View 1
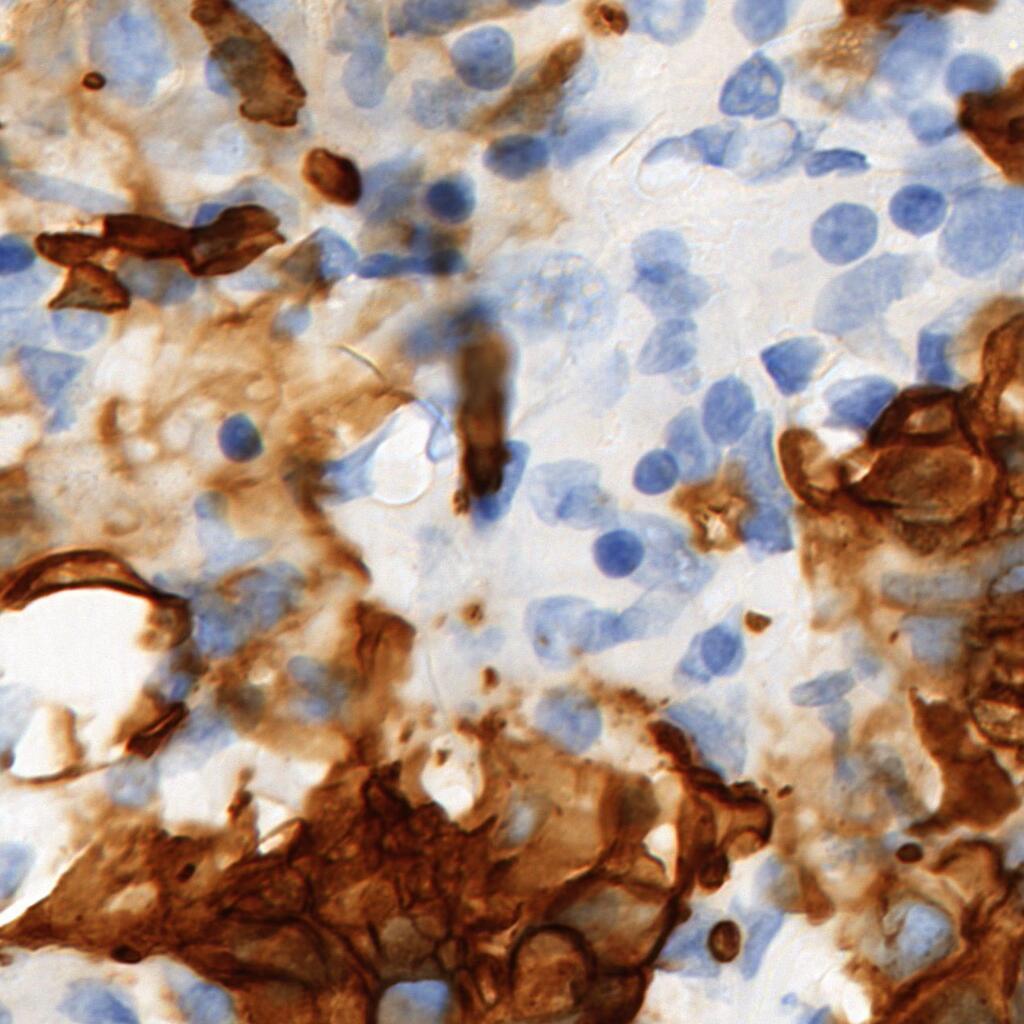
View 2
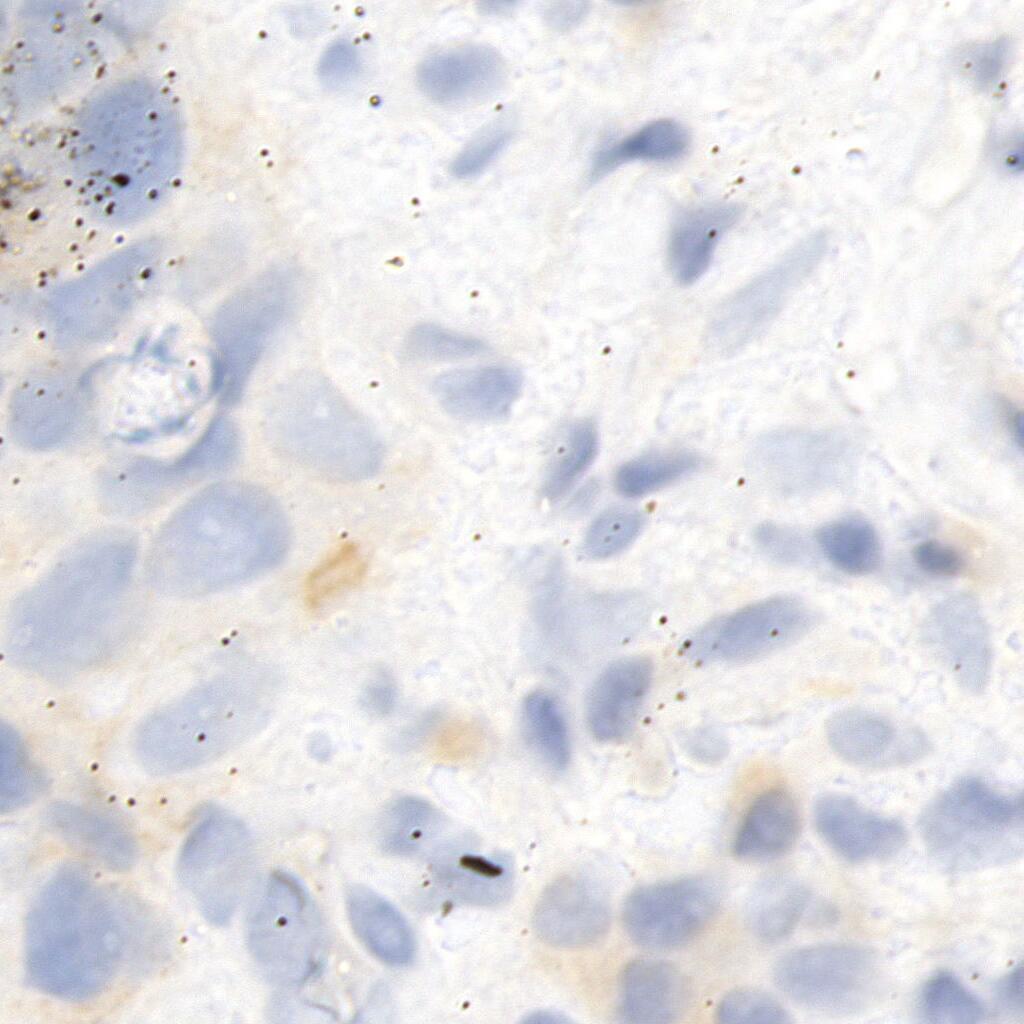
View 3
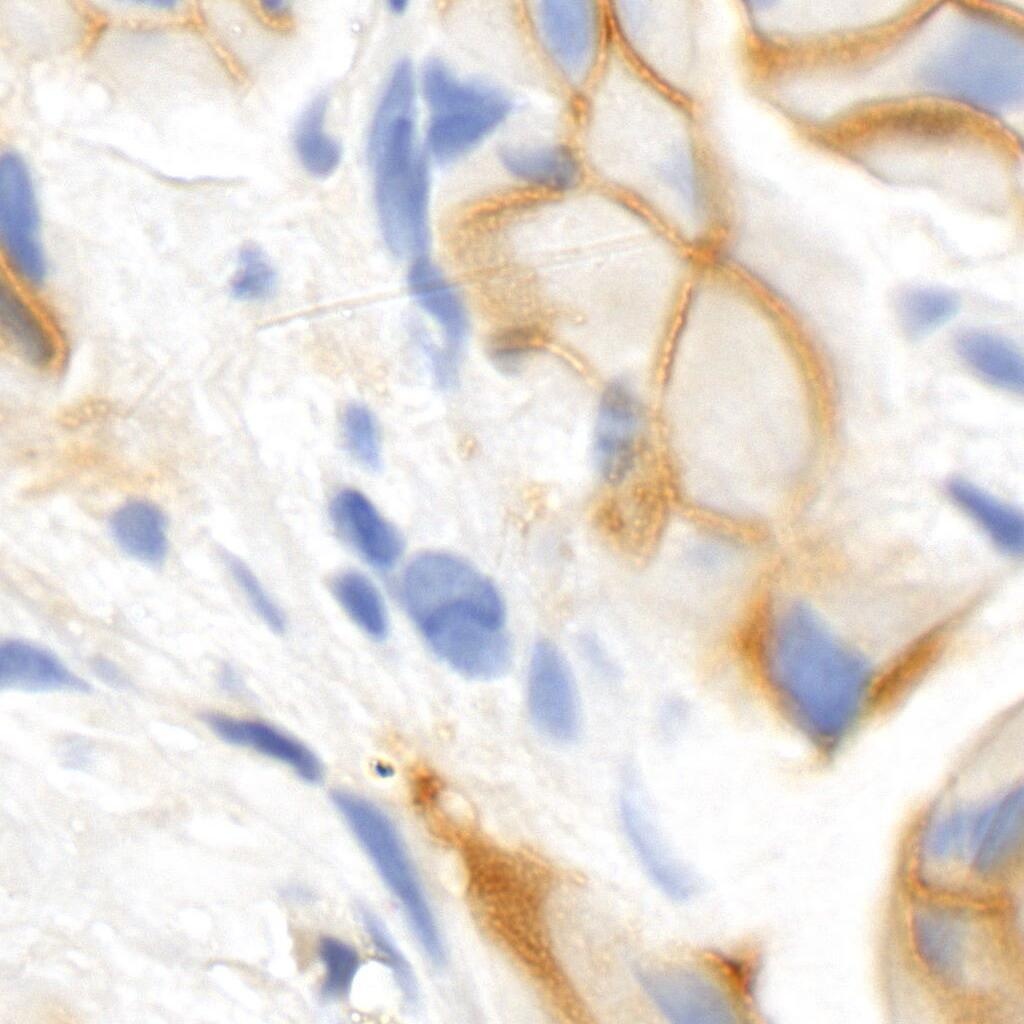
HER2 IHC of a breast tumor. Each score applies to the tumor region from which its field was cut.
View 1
Region's HER2 IHC score: 3+, positive. This score means intense, complete circumferential membrane staining in over 10% of tumor cells.
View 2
The region scores 0, which is negative.
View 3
The region is equivocal for HER2 by immunohistochemistry (score 2+).